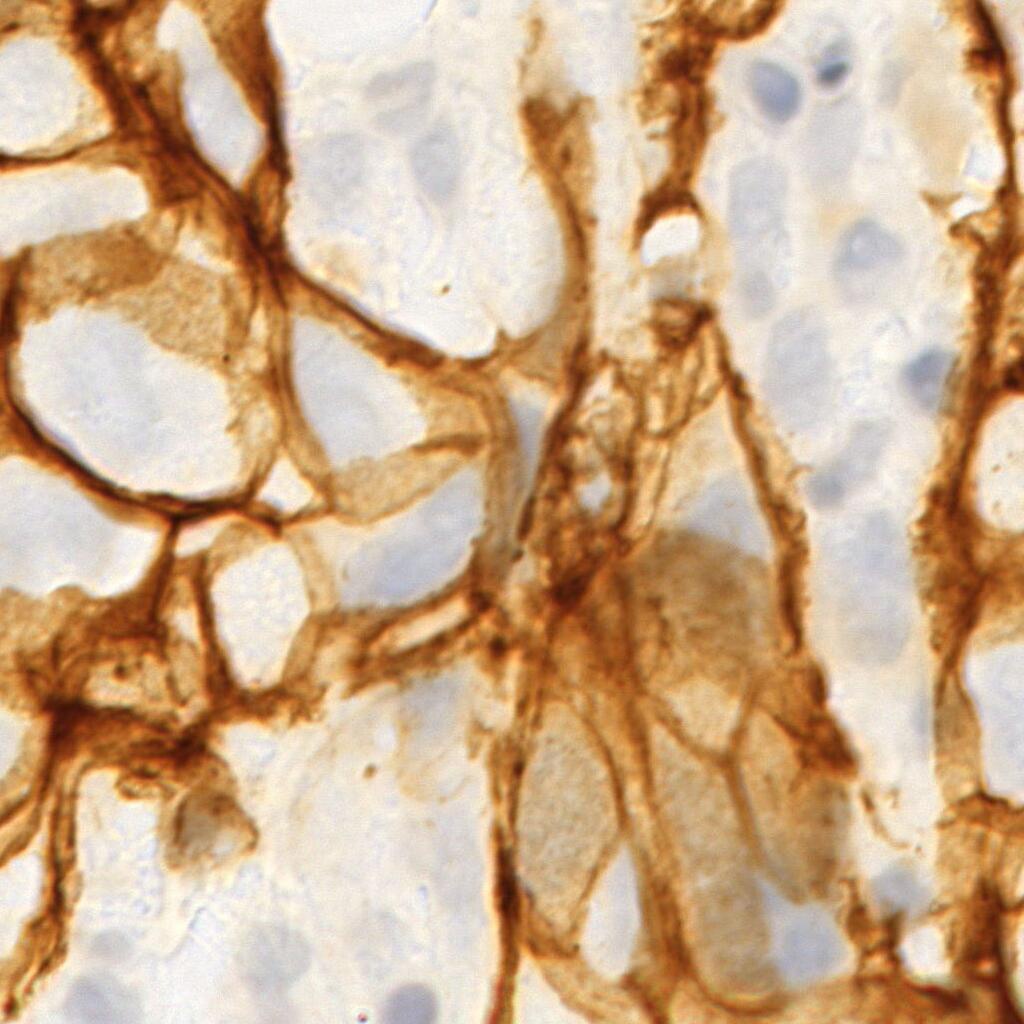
Breast carcinoma, HER2 immunostain.
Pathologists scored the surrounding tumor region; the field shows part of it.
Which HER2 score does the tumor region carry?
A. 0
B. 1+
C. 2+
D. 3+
D. 3+